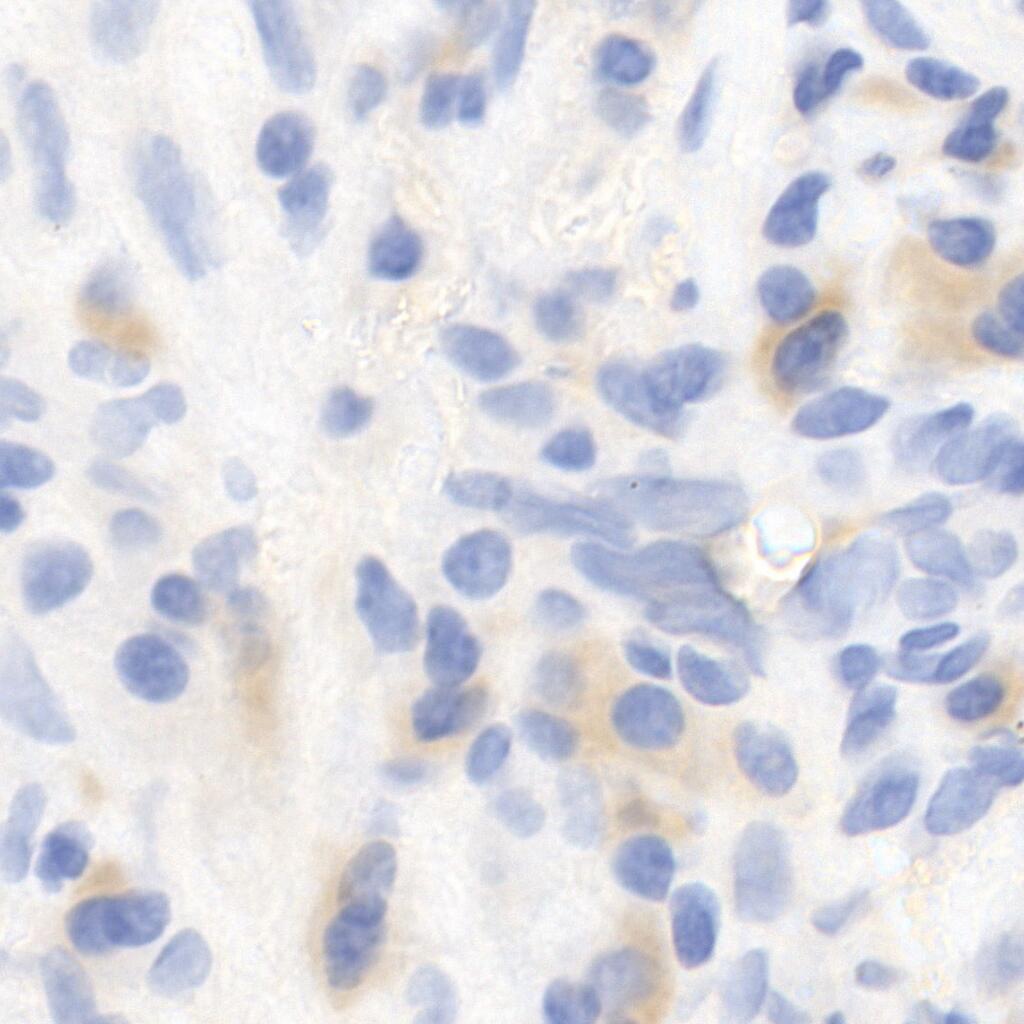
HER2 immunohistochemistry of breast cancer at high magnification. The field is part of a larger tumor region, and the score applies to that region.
HER2 score of the region: 0
Interpretation: negative